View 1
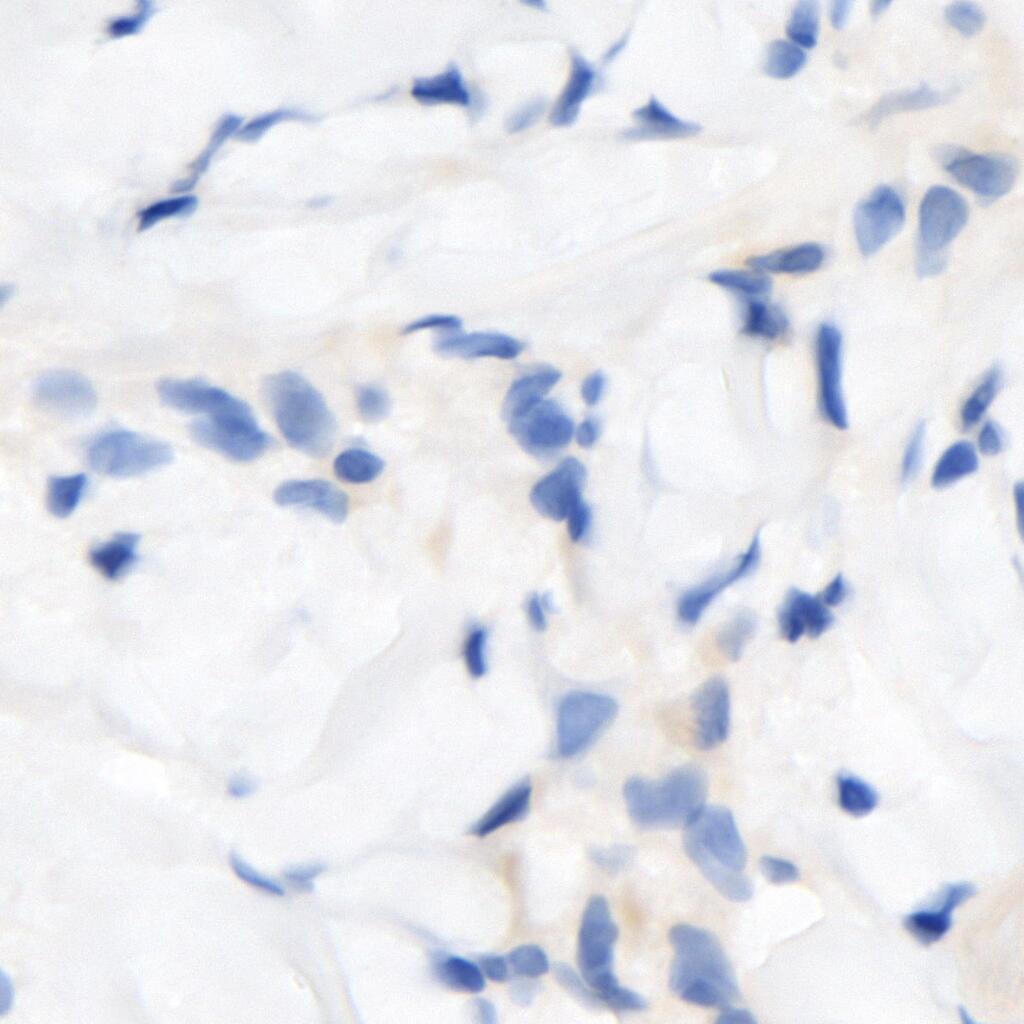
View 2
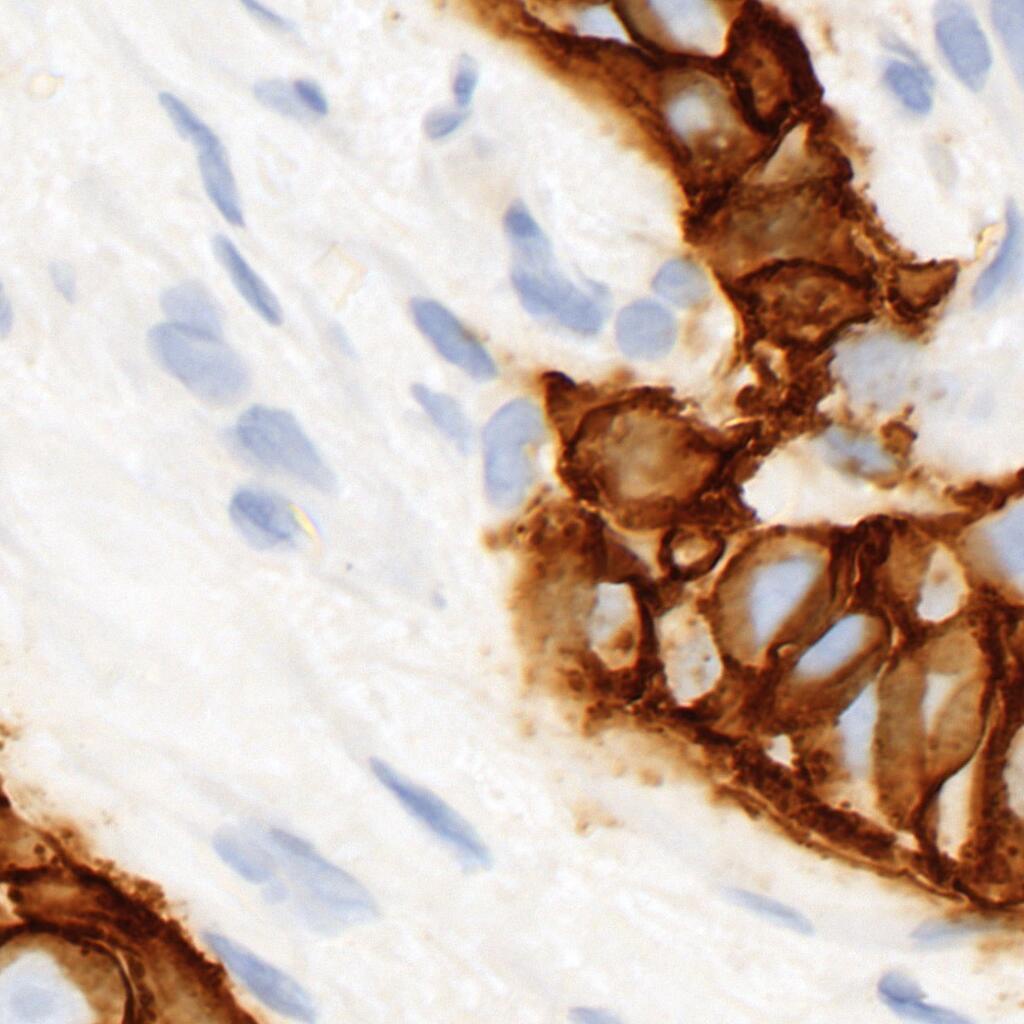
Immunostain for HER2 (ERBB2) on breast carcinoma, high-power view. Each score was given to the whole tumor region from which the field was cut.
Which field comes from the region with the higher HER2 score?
The region of View 2 (3+) scores higher than the region of View 1 (0).
View 1: negative.
View 2: positive.